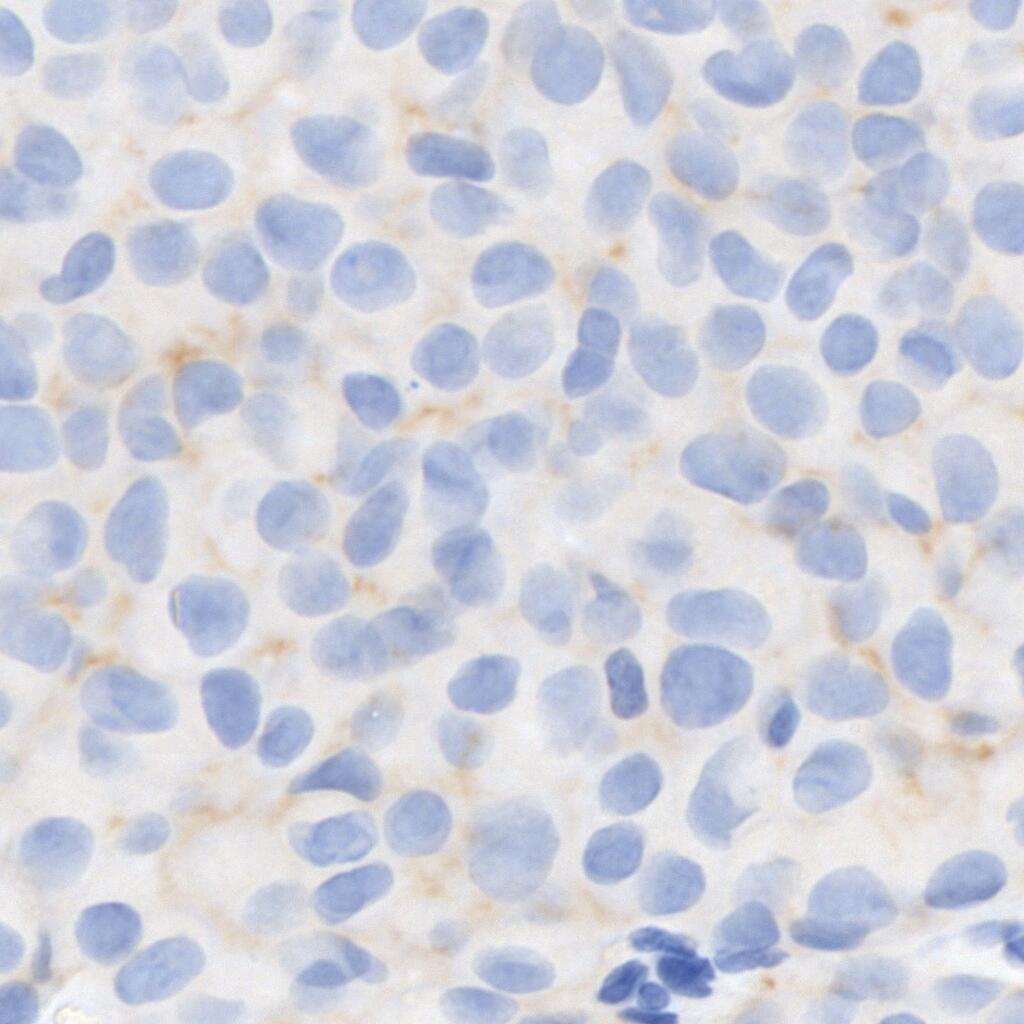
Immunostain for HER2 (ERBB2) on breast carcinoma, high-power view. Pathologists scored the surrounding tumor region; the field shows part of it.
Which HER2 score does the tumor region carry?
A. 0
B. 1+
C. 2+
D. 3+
A. 0